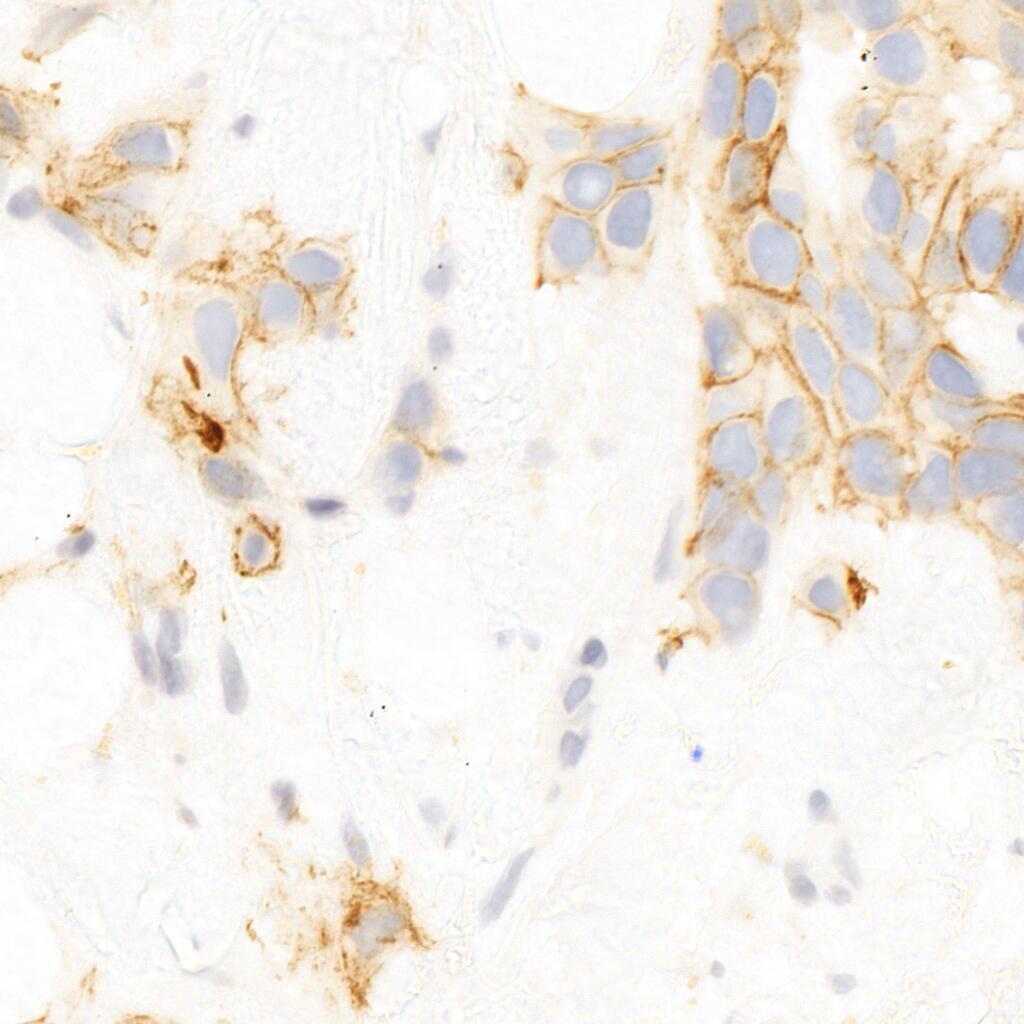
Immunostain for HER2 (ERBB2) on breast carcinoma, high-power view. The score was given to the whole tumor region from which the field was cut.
HER2 score of the region: 1+ (negative).